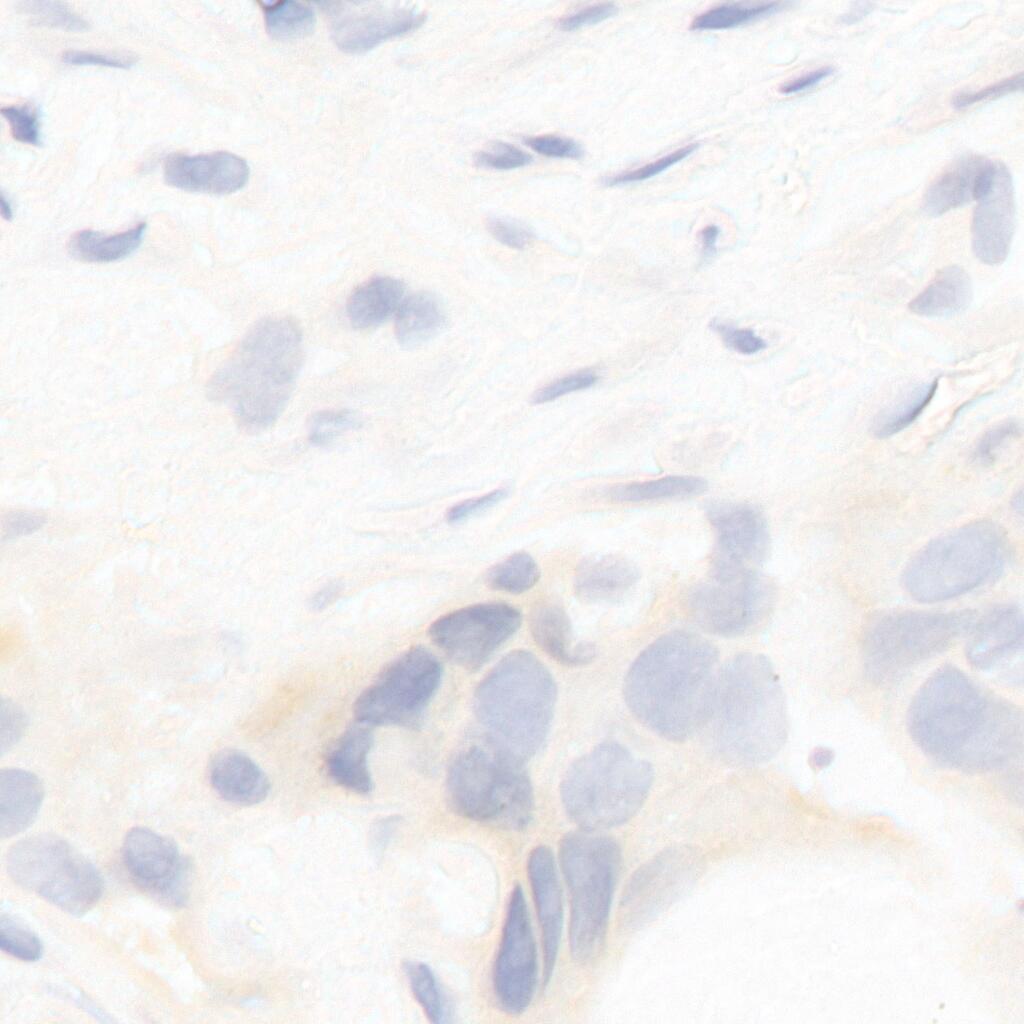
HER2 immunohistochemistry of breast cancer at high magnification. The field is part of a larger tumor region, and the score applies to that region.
HER2 score of the region: 0 (negative).